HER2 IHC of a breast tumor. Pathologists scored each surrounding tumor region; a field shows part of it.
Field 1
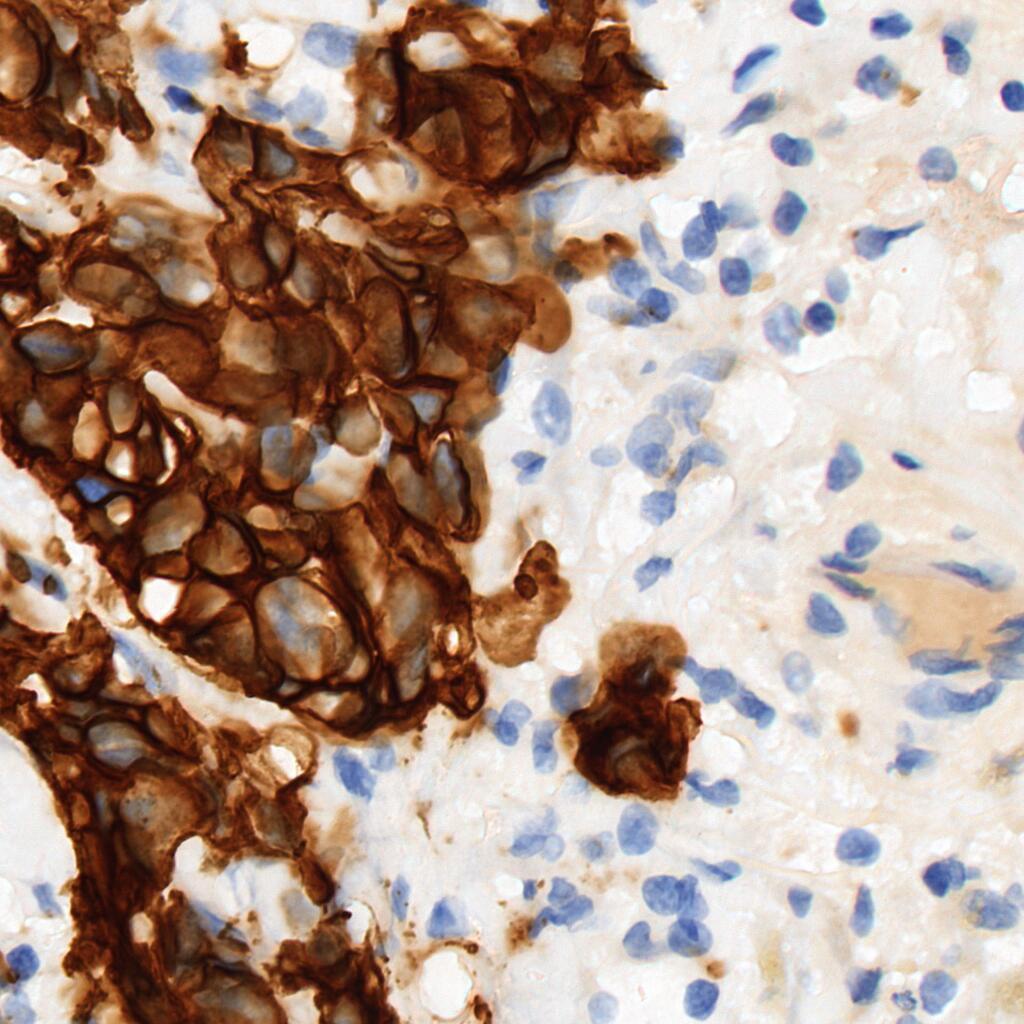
The region is positive for HER2 by immunohistochemistry (score 3+).
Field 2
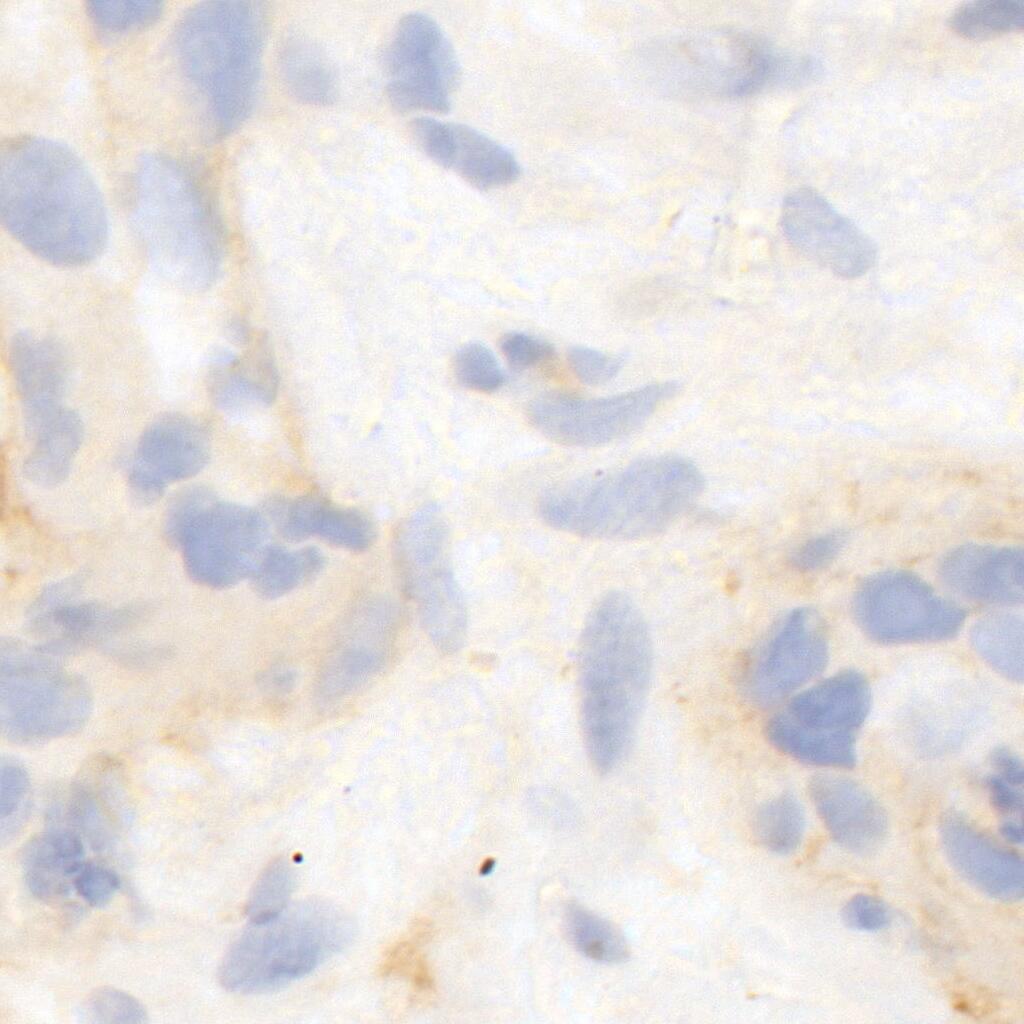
Region's HER2 IHC score: 1+, negative.
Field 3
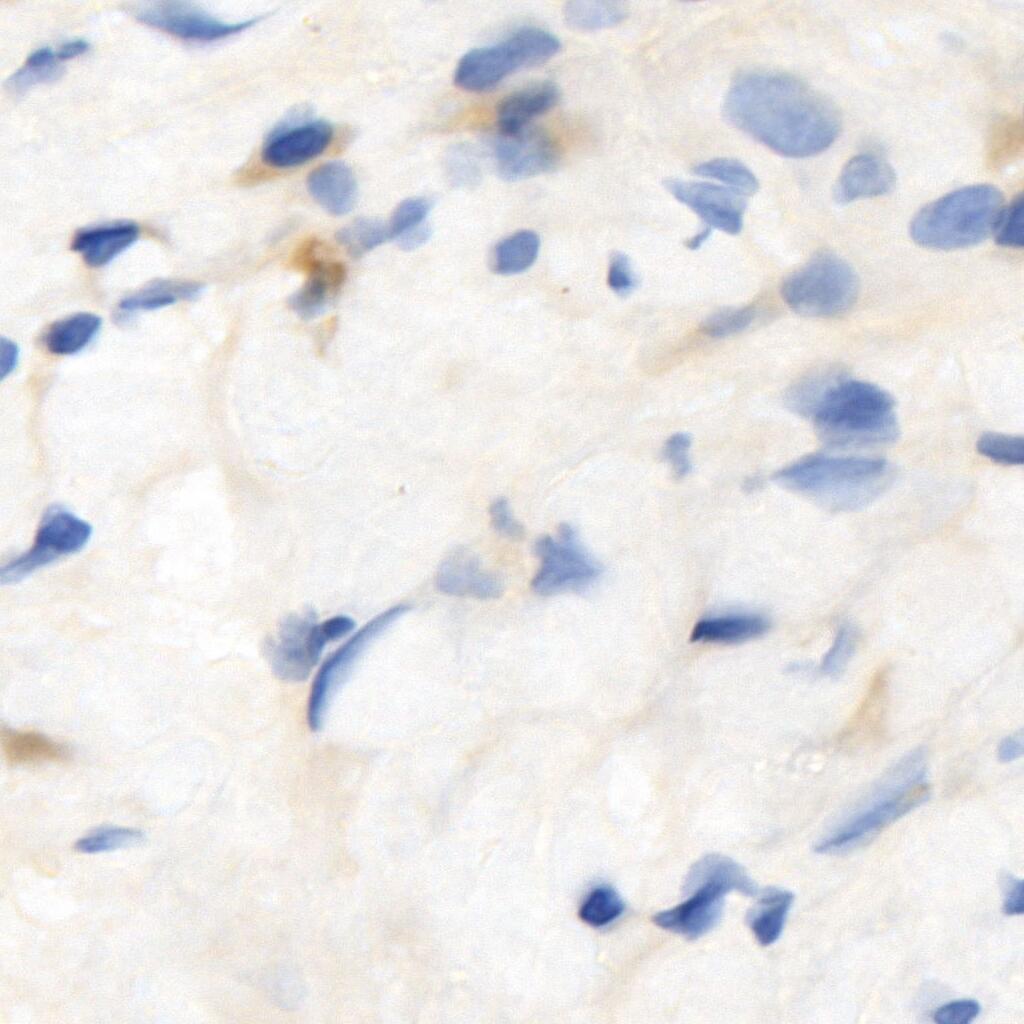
The region scores 0, which is negative.